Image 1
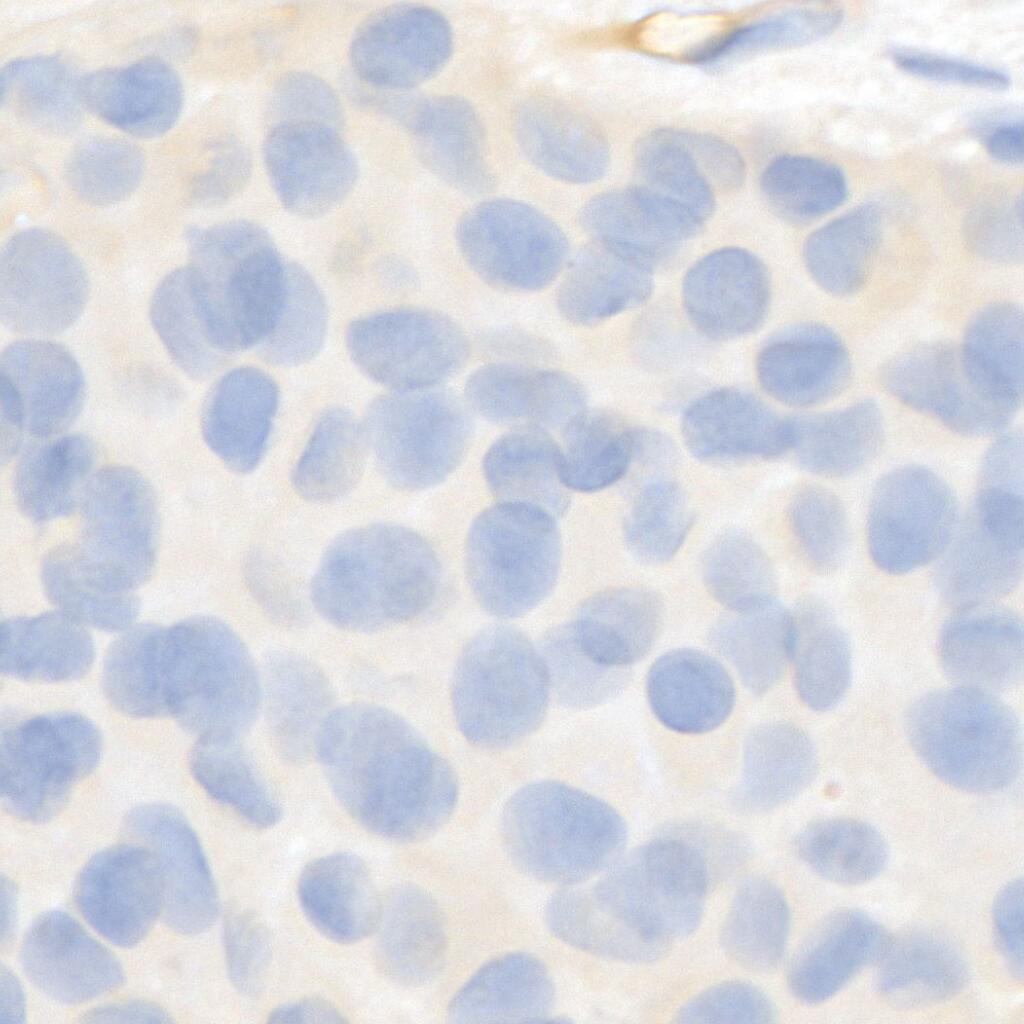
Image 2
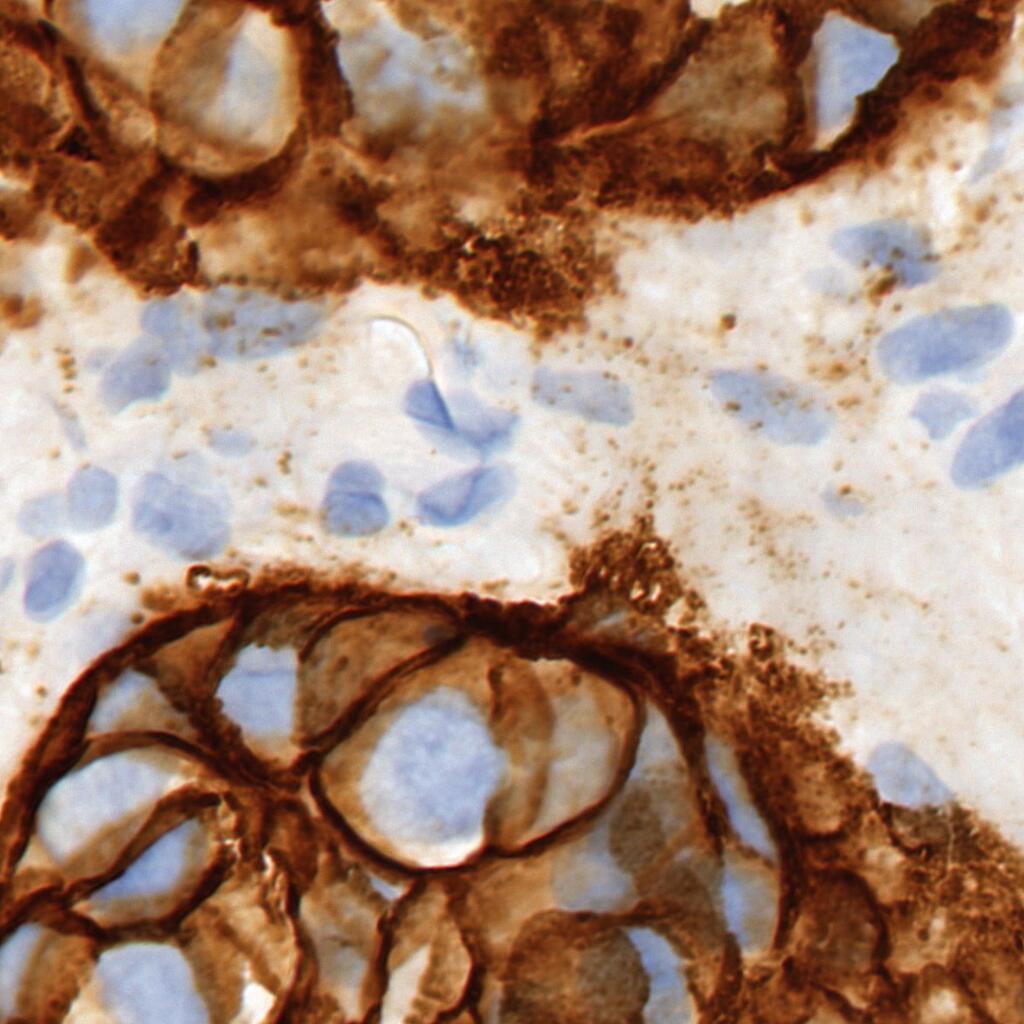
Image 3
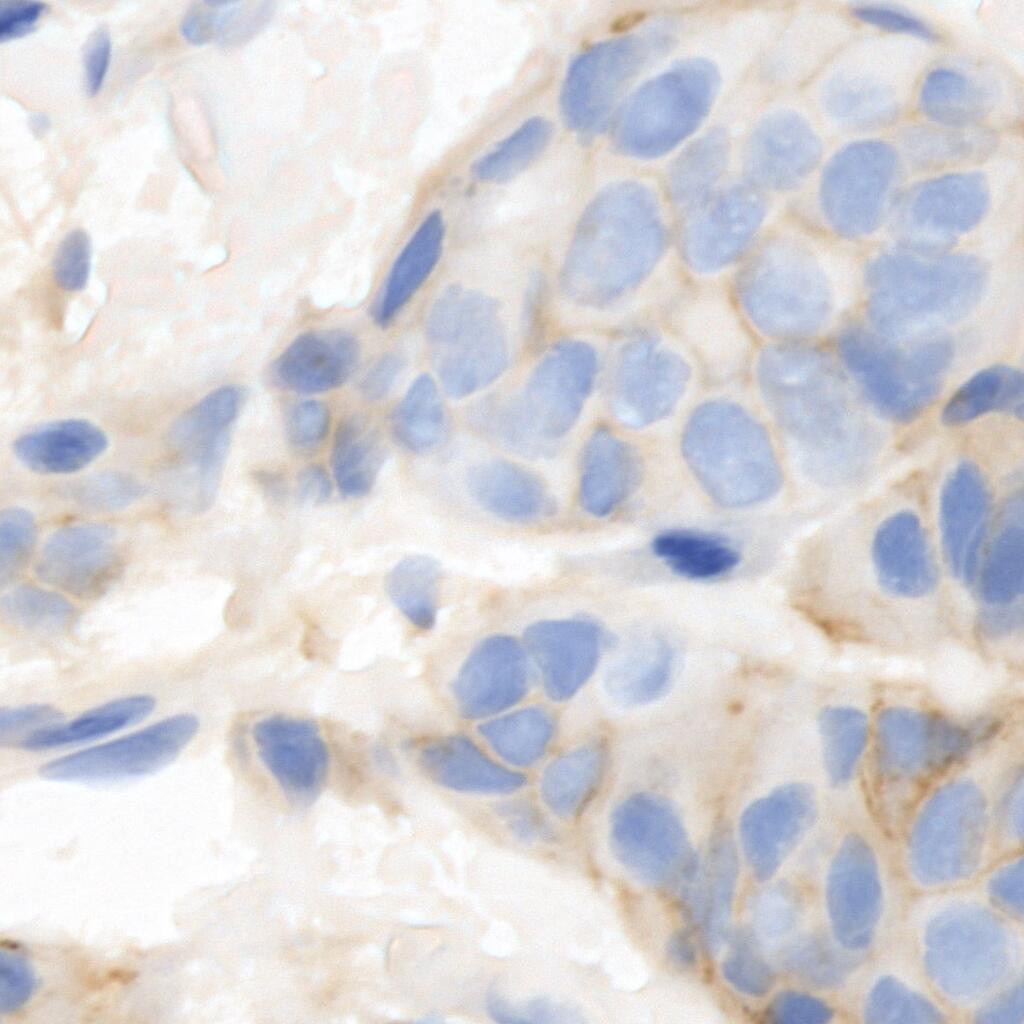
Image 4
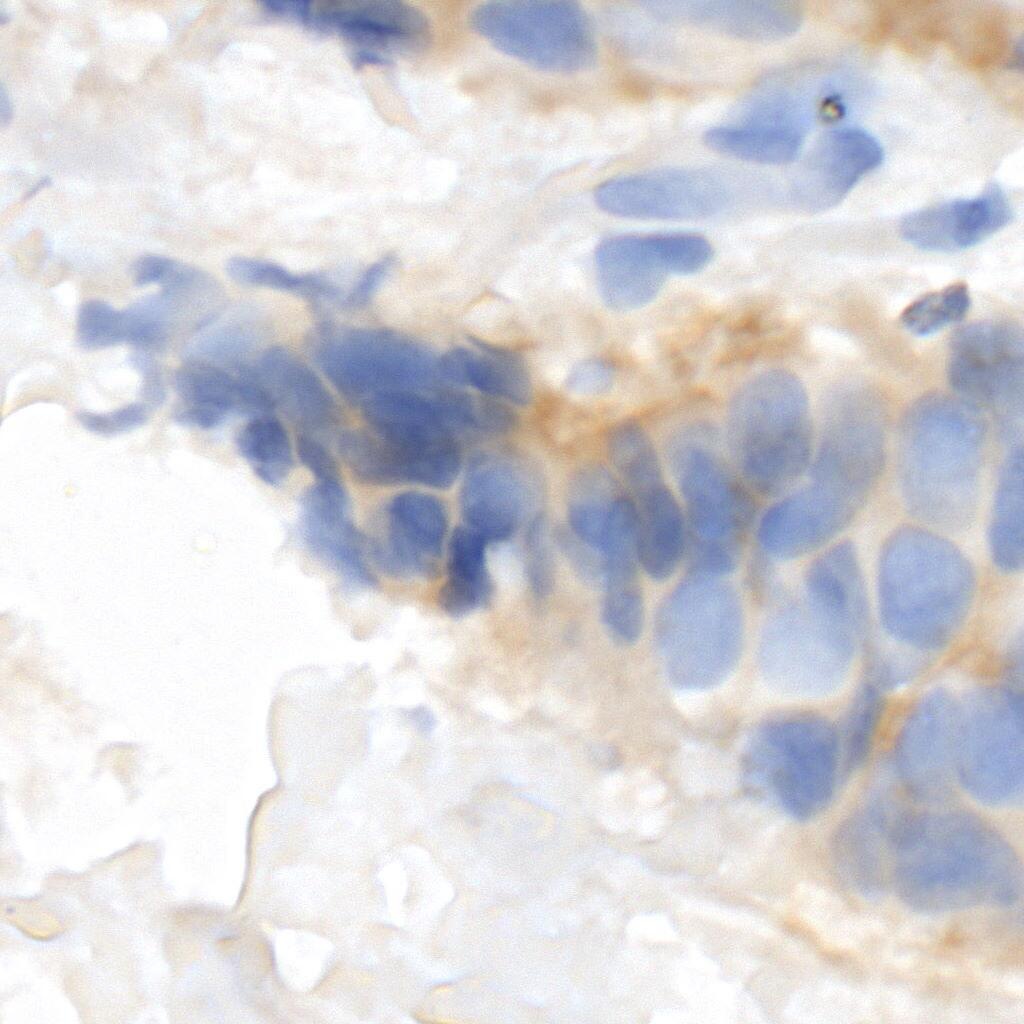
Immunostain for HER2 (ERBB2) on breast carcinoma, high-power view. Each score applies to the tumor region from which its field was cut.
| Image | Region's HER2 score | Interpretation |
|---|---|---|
| 1 | 0 | negative |
| 2 | 3+ | positive |
| 3 | 1+ | negative |
| 4 | 1+ | negative |